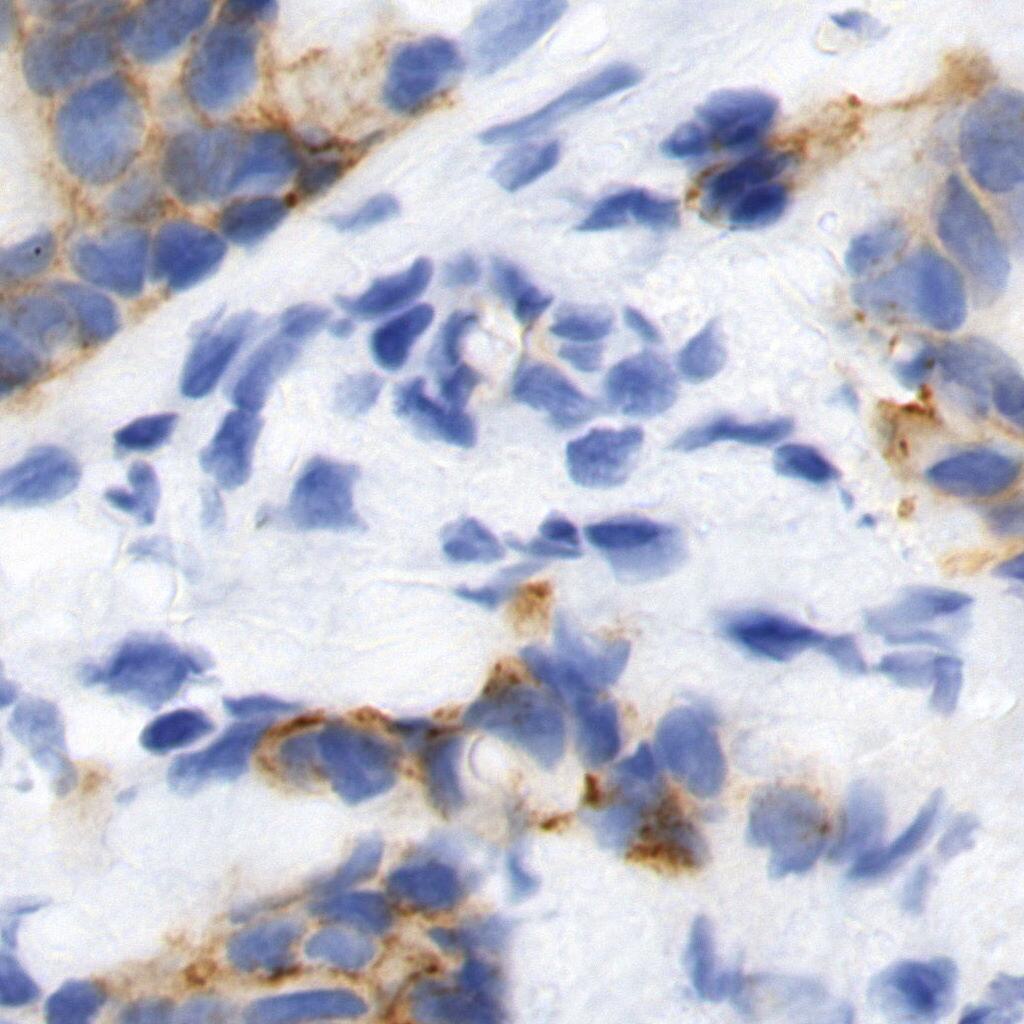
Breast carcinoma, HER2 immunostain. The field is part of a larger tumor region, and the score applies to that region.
Region's HER2 IHC score: 1+
Interpretation: negative